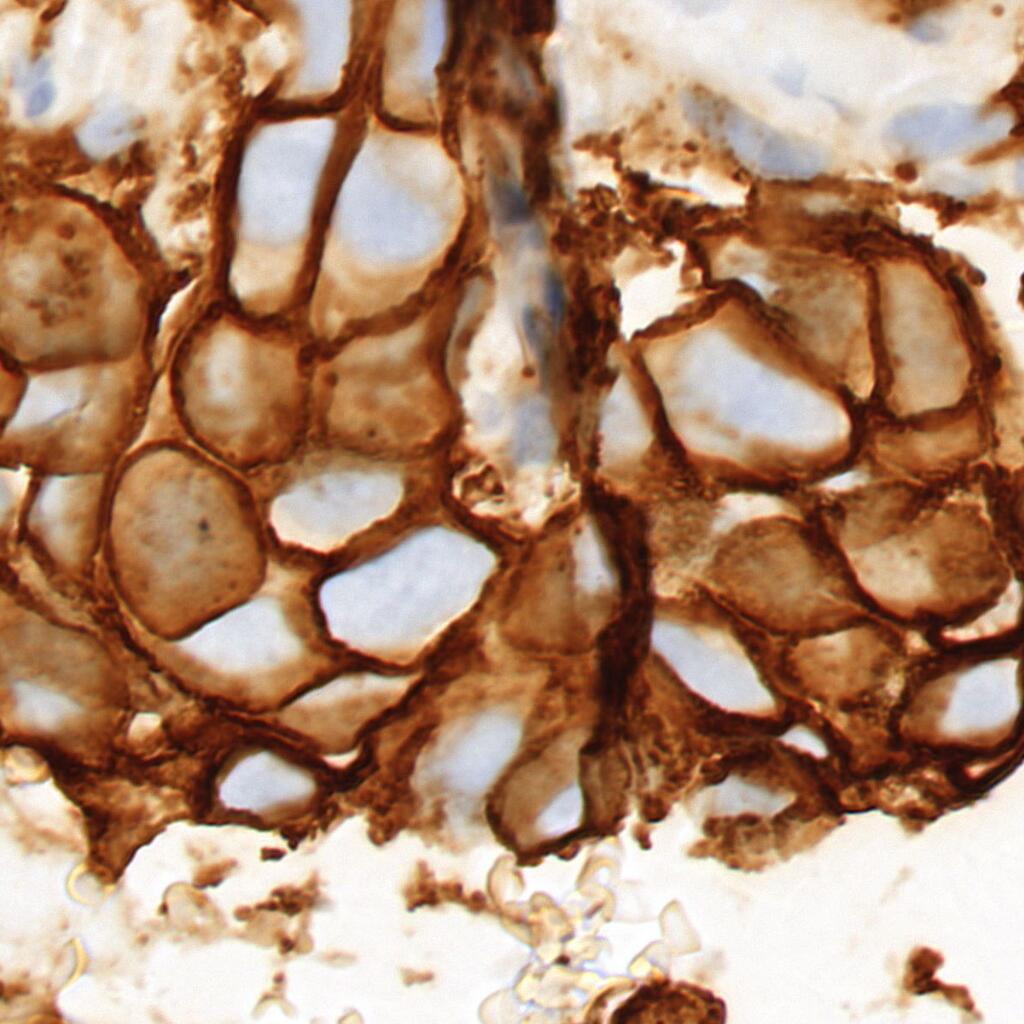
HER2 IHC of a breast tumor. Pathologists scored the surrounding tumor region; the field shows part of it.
HER2 score of the region: 3+ (positive).